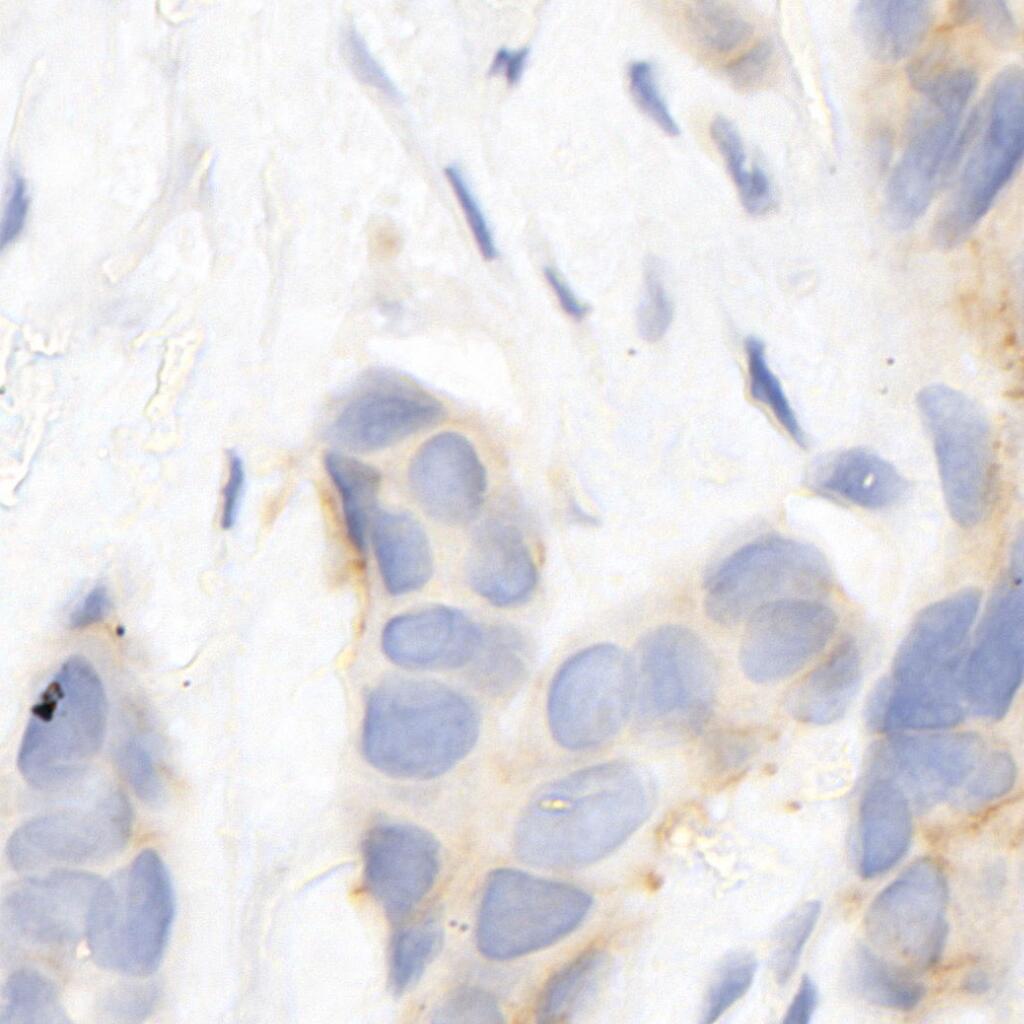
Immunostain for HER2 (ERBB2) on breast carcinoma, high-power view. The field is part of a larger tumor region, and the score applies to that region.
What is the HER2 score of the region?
The region scores 1+, a score defined as faint or weak, incomplete membrane staining. The result is negative.